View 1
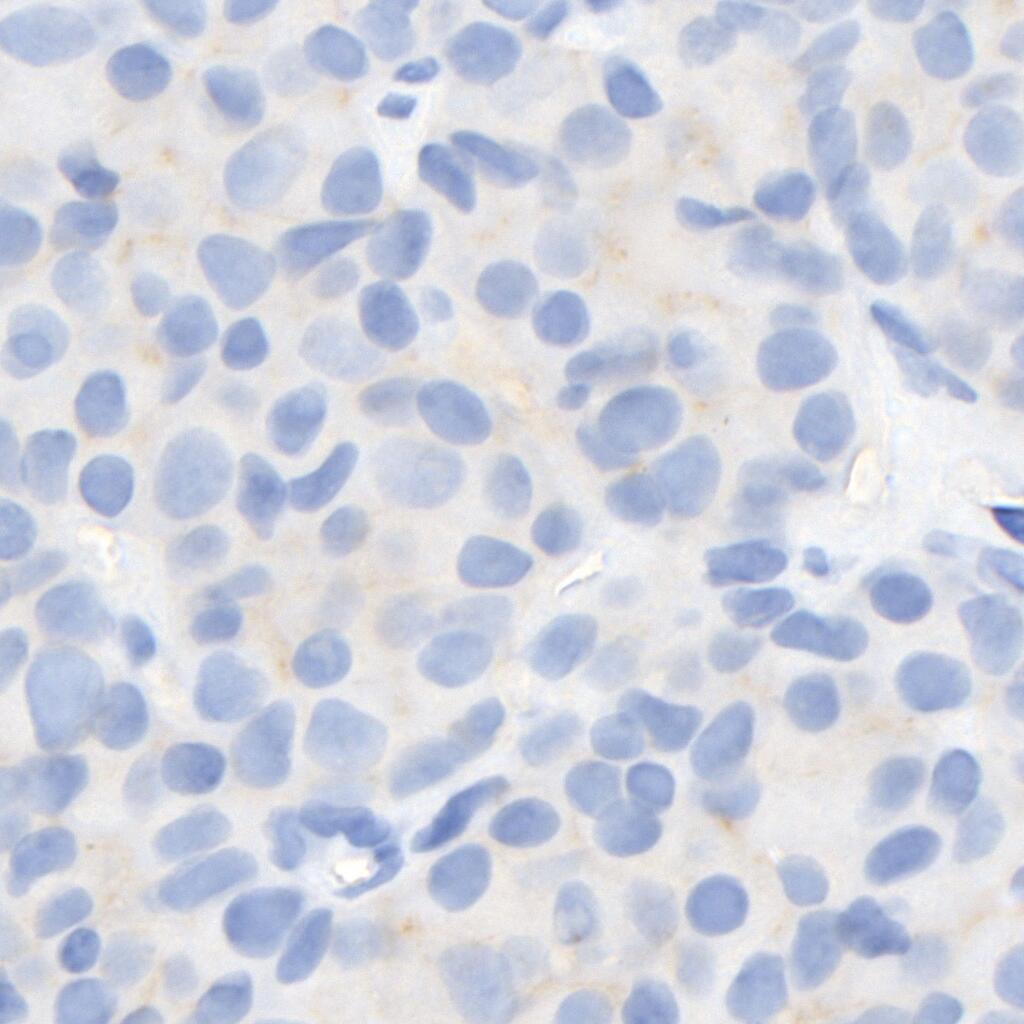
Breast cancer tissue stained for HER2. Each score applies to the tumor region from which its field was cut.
{"region_her2_ihc_score": "0", "interpretation": "negative"}
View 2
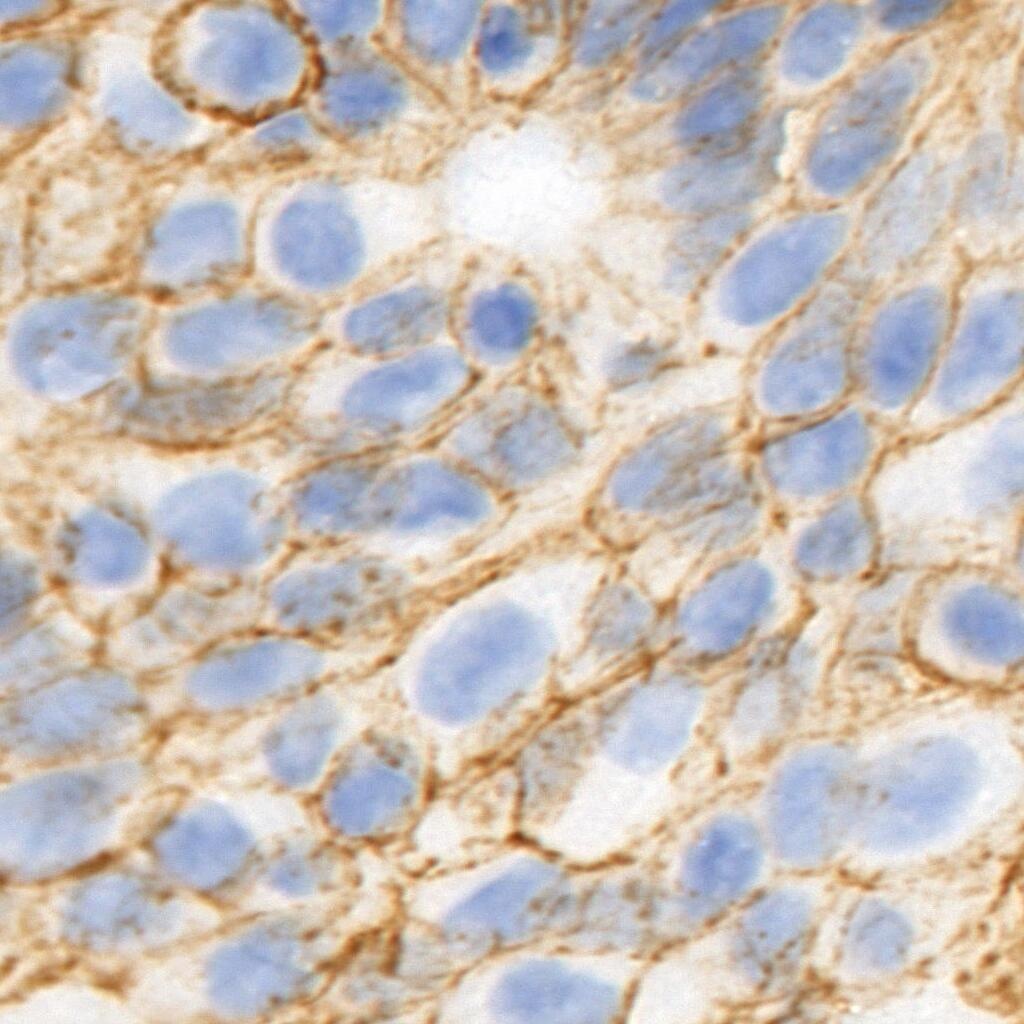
{"region_her2_ihc_score": "2+", "interpretation": "equivocal"}
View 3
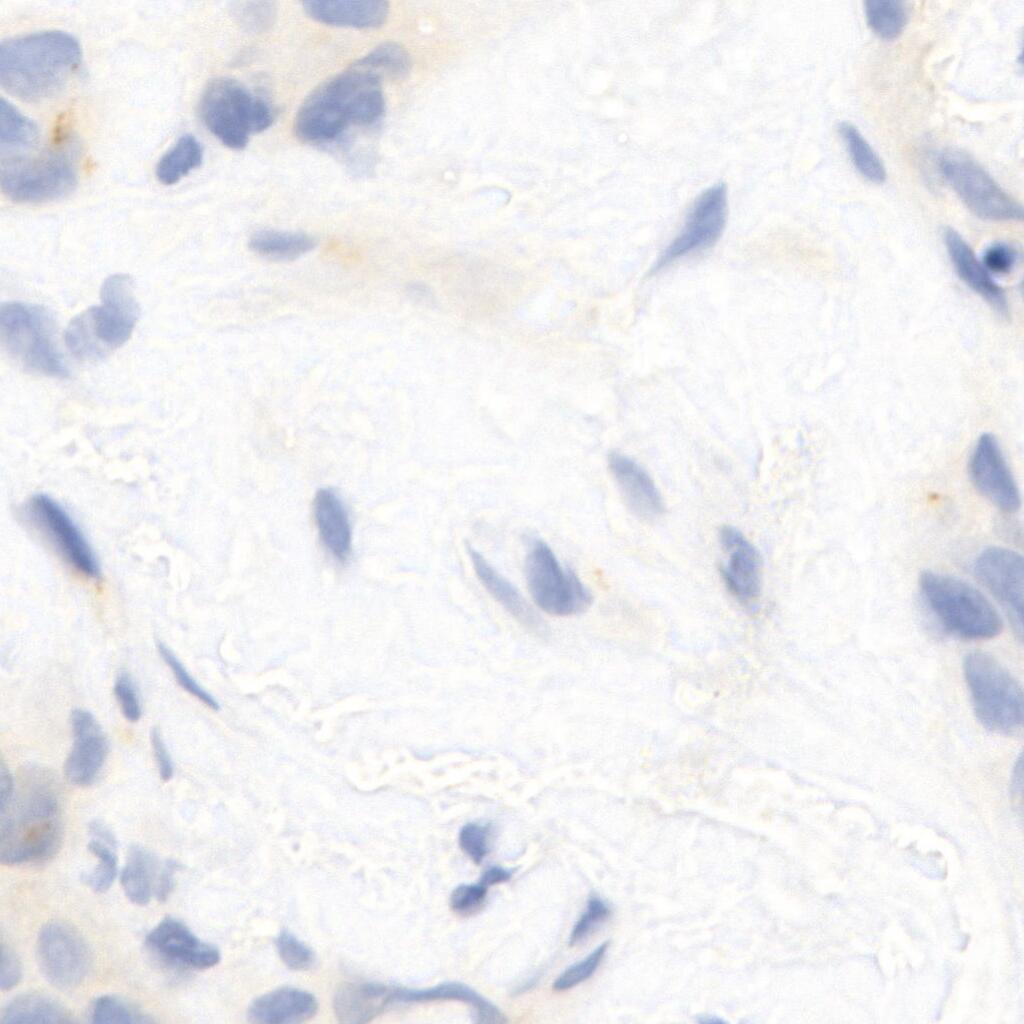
{"region_her2_score": "0", "interpretation": "negative"}